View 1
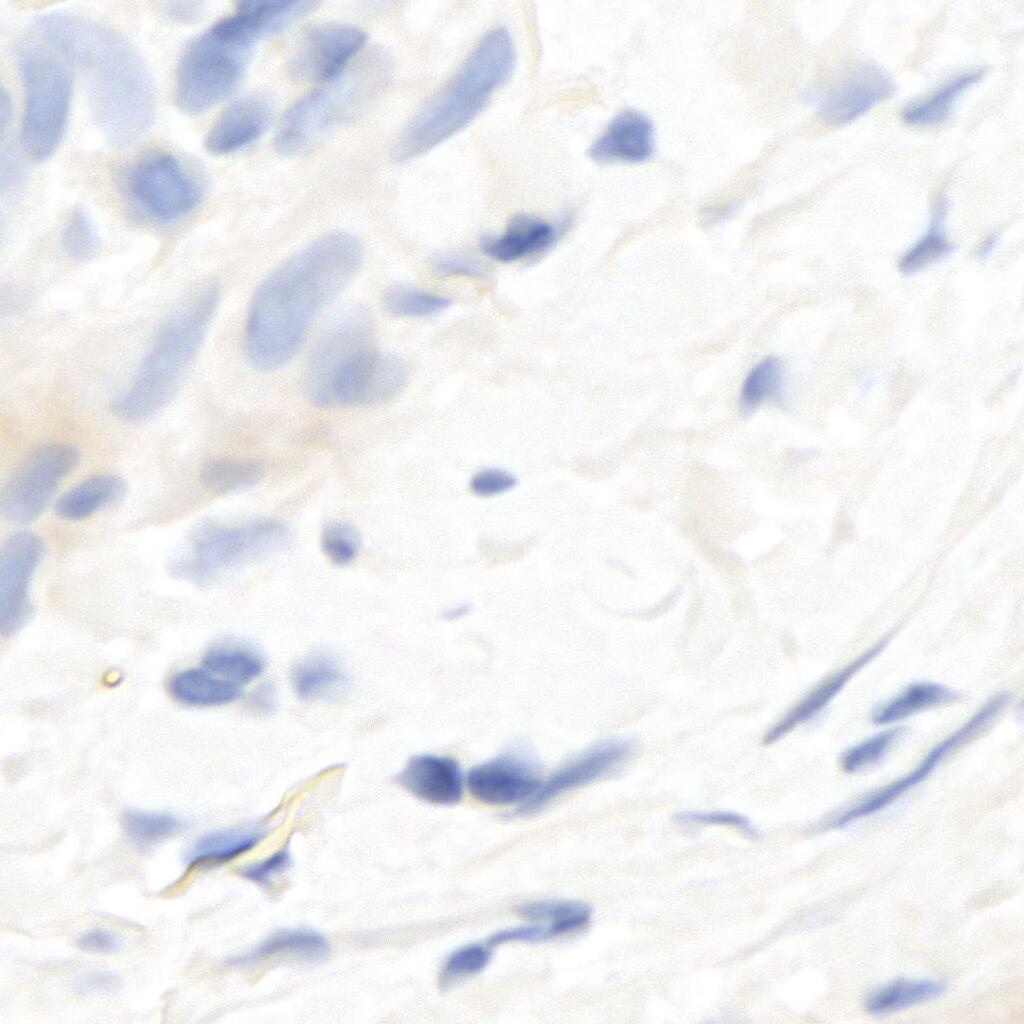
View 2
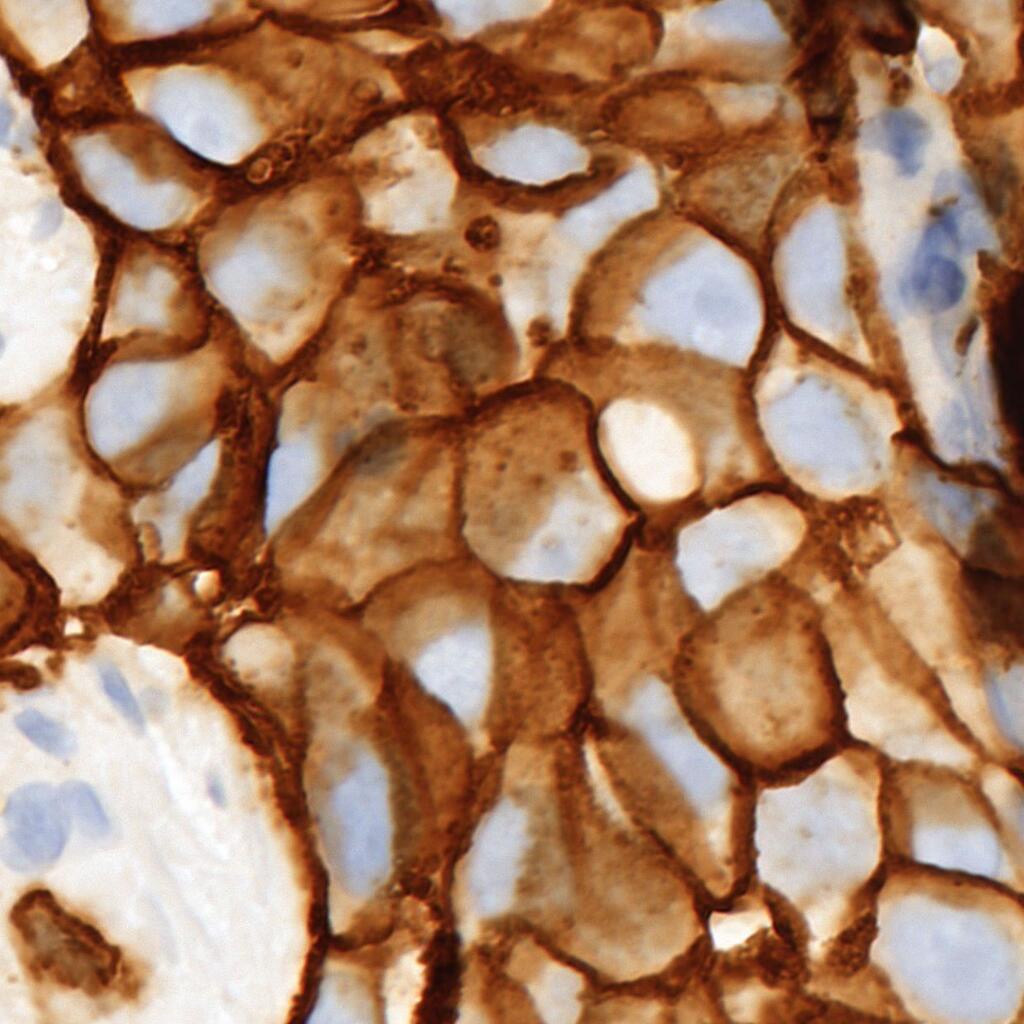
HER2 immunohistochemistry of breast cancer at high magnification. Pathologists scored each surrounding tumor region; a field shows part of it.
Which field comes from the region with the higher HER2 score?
The region of View 2 (3+) scores higher than the region of View 1 (0).
View 1: negative.
View 2: positive.